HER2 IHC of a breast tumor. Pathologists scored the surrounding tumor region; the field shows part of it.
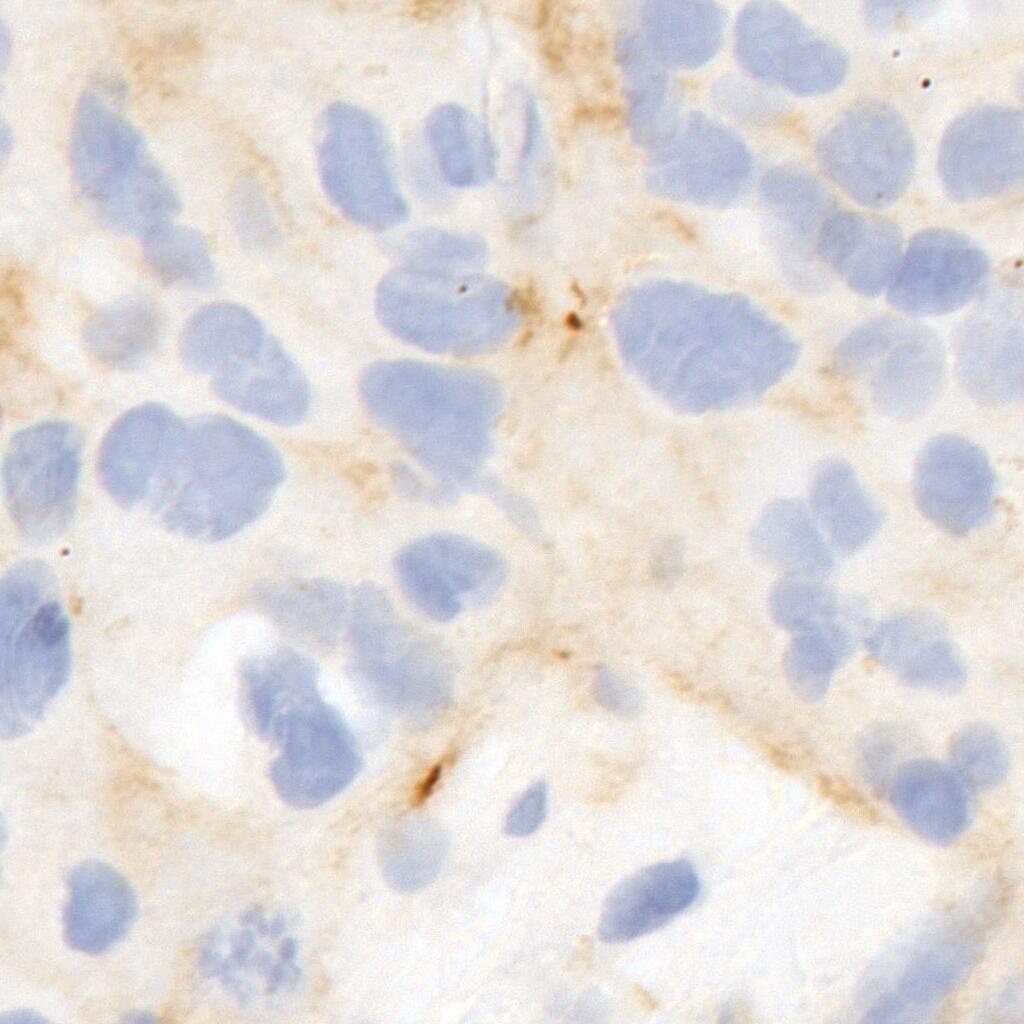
The region is negative for HER2 by immunohistochemistry (score 1+).